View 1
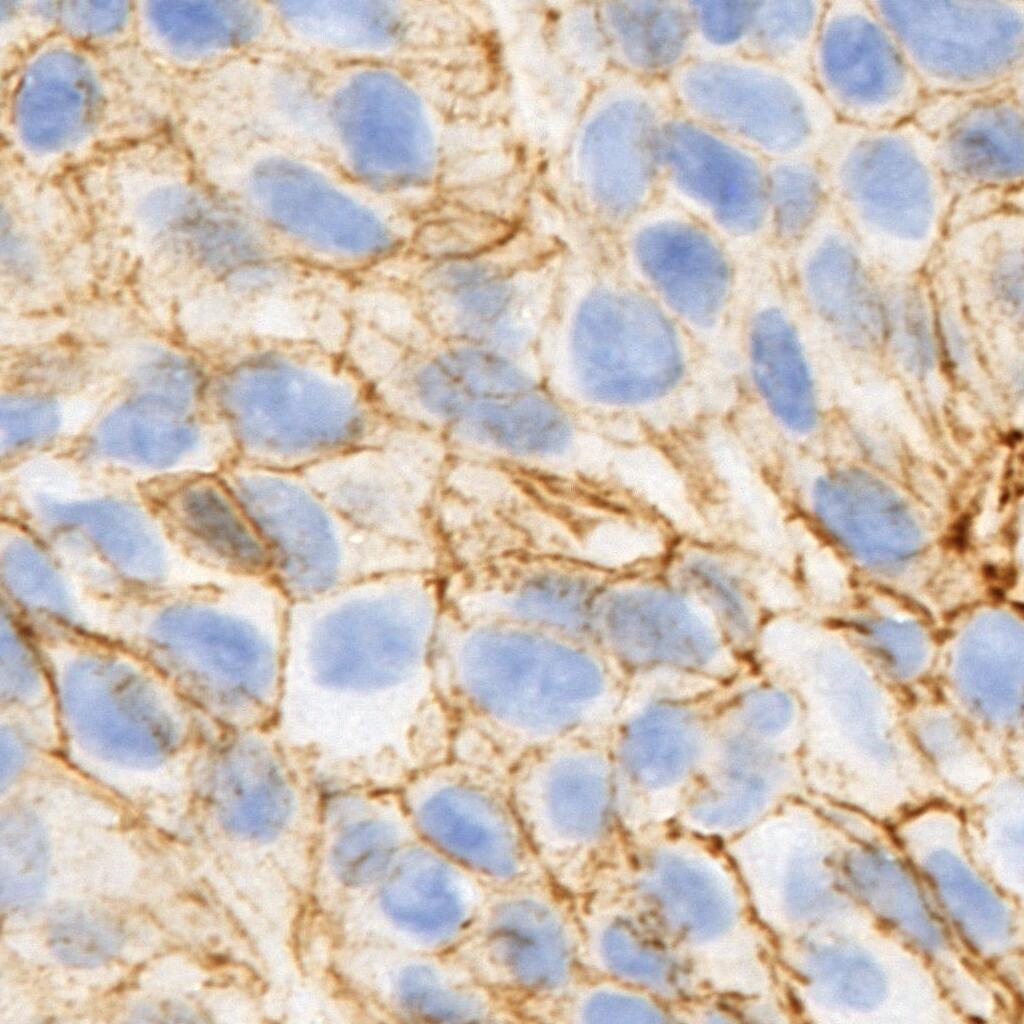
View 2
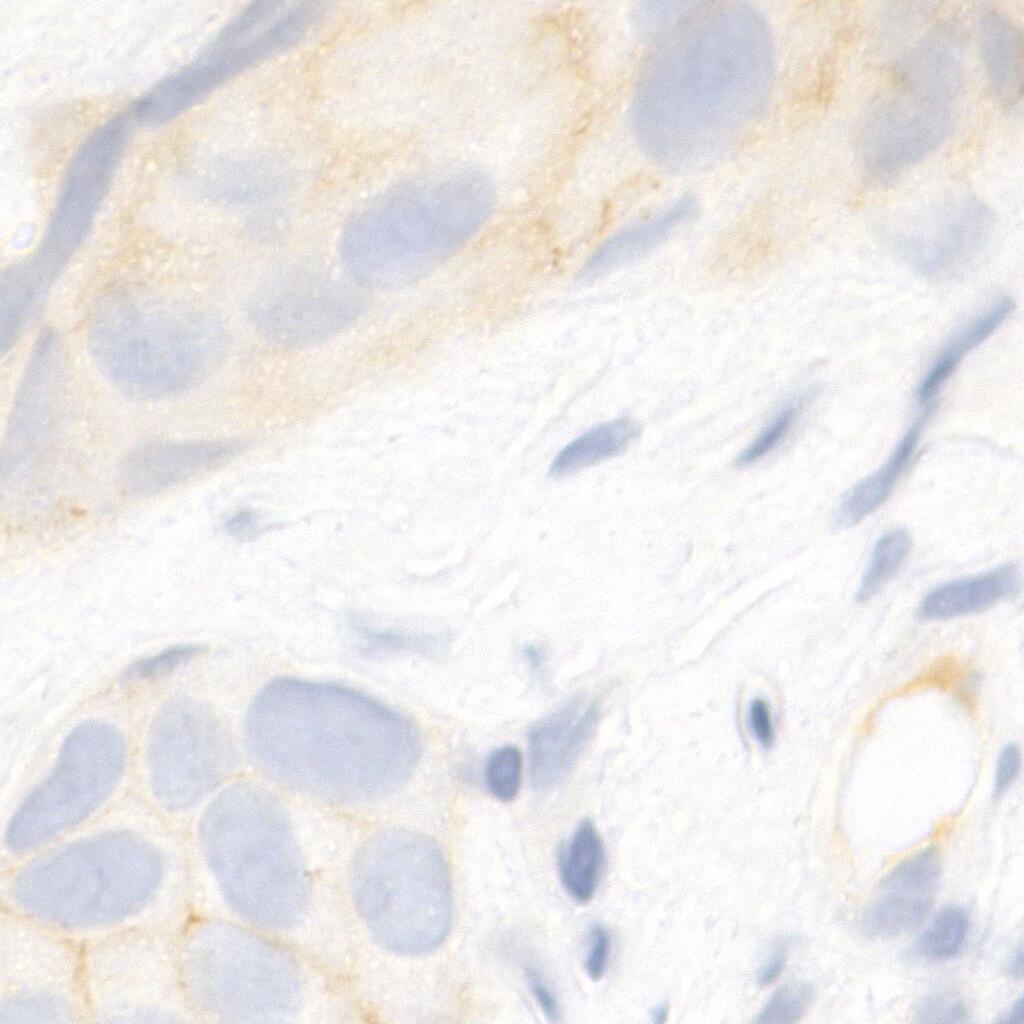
Immunostain for HER2 (ERBB2) on breast carcinoma, high-power view.
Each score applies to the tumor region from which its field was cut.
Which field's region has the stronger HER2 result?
The region of View 1 (2+) scores higher than the region of View 2 (1+).
View 1: equivocal.
View 2: negative.